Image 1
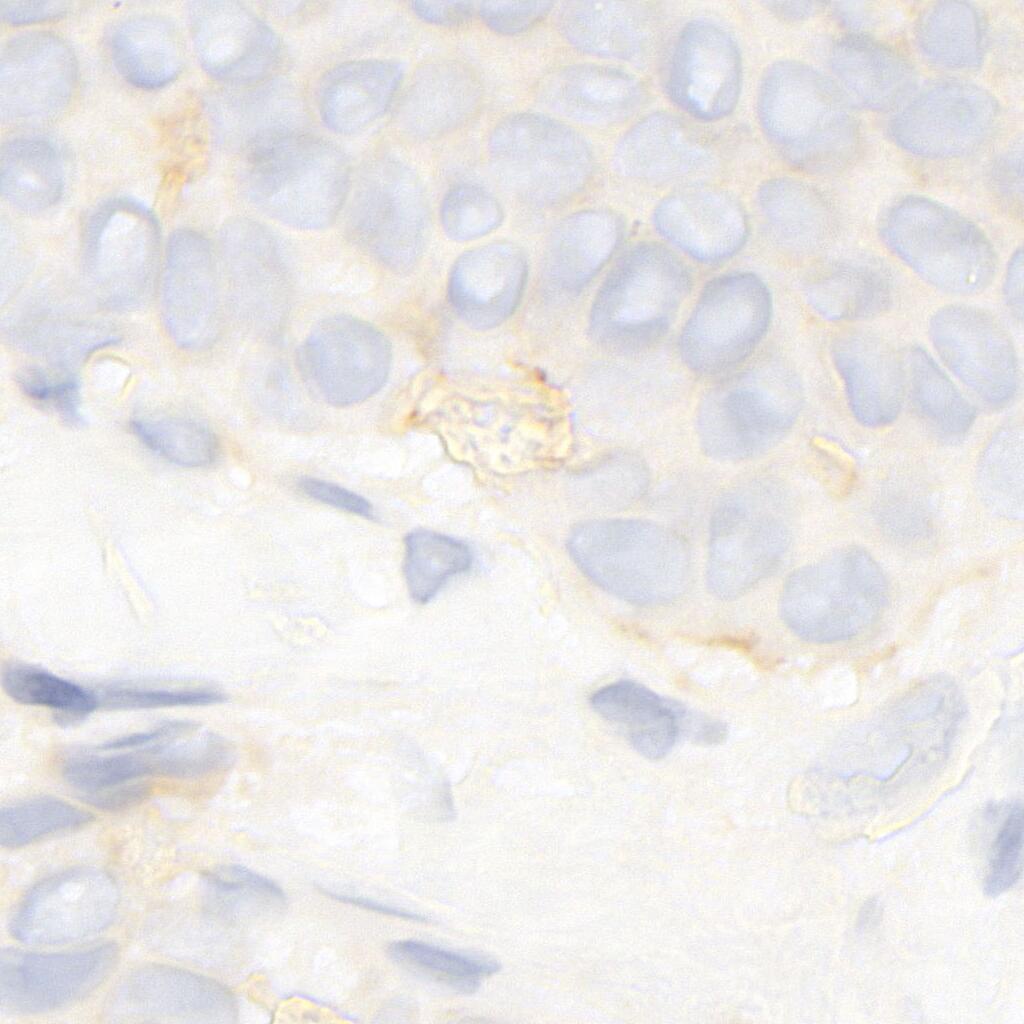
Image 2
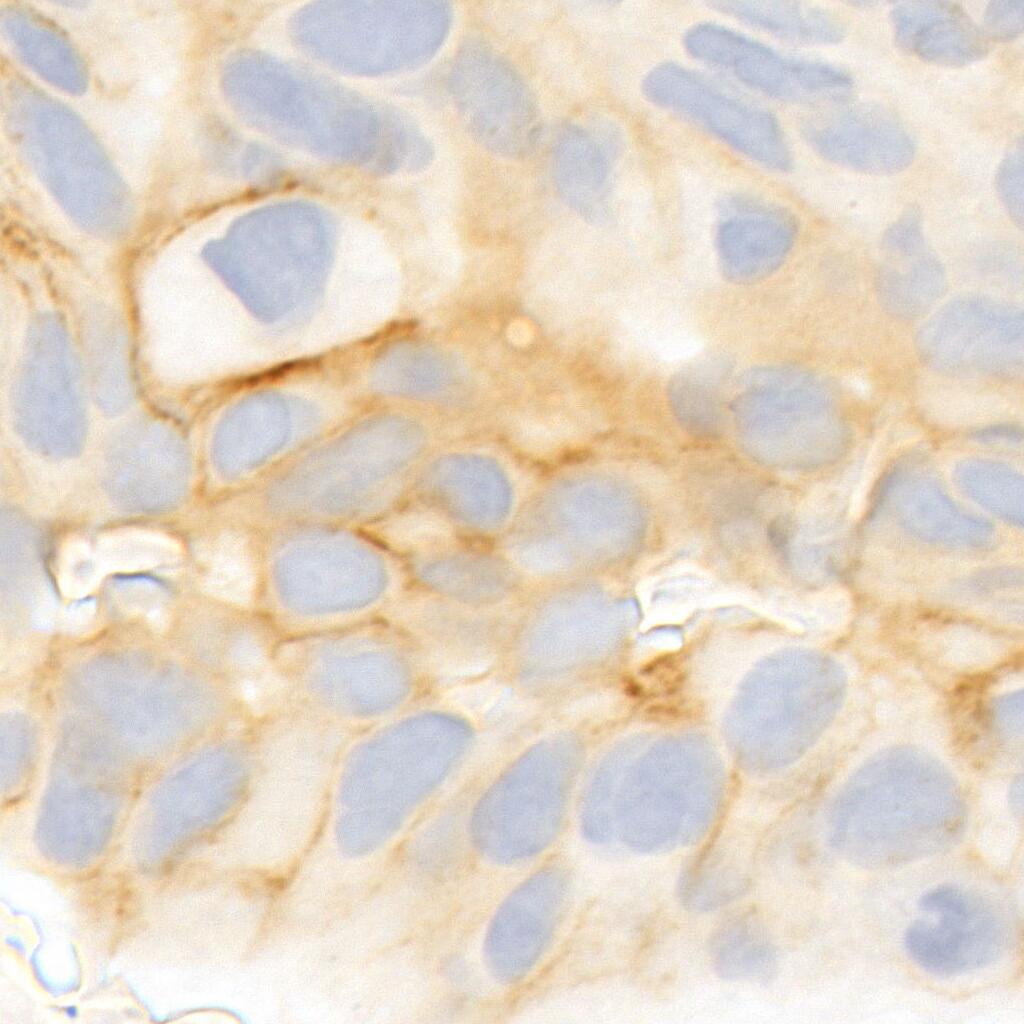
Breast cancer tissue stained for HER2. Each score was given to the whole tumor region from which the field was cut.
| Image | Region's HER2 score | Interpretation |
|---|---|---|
| 1 | 0 | negative |
| 2 | 1+ | negative |